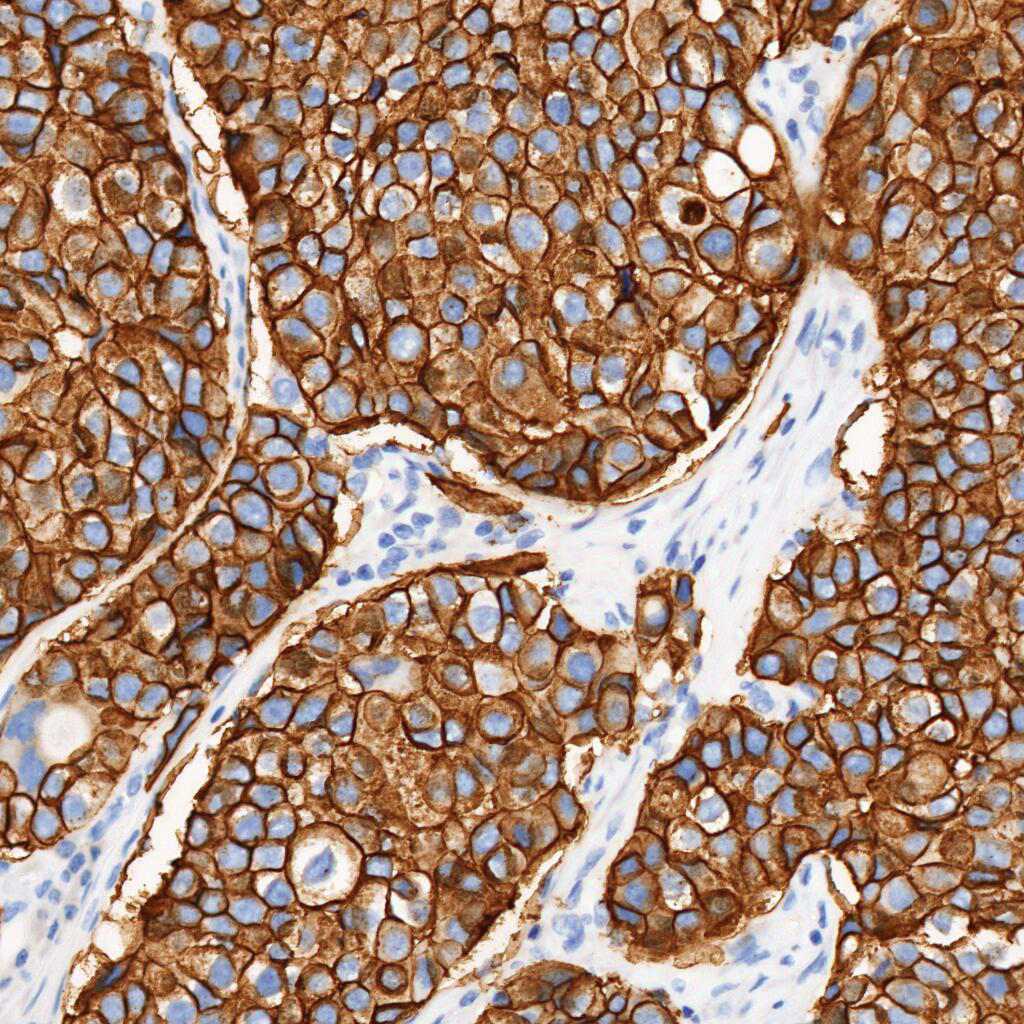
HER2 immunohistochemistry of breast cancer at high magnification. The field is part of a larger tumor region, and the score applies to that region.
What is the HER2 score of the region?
IHC score of the tumor region: 3+ (positive).